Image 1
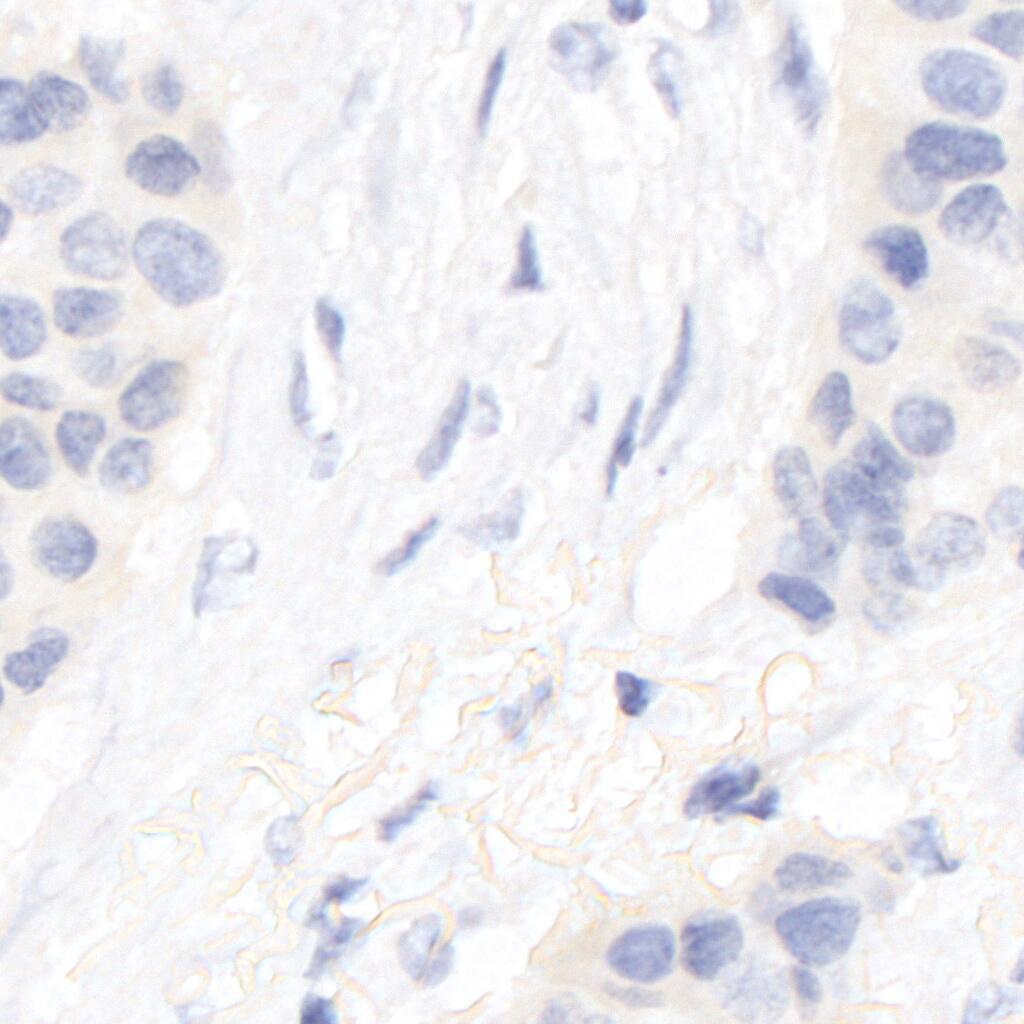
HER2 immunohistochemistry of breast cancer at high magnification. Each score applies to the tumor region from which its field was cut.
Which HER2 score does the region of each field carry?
HER2 score of the region: 0, negative.
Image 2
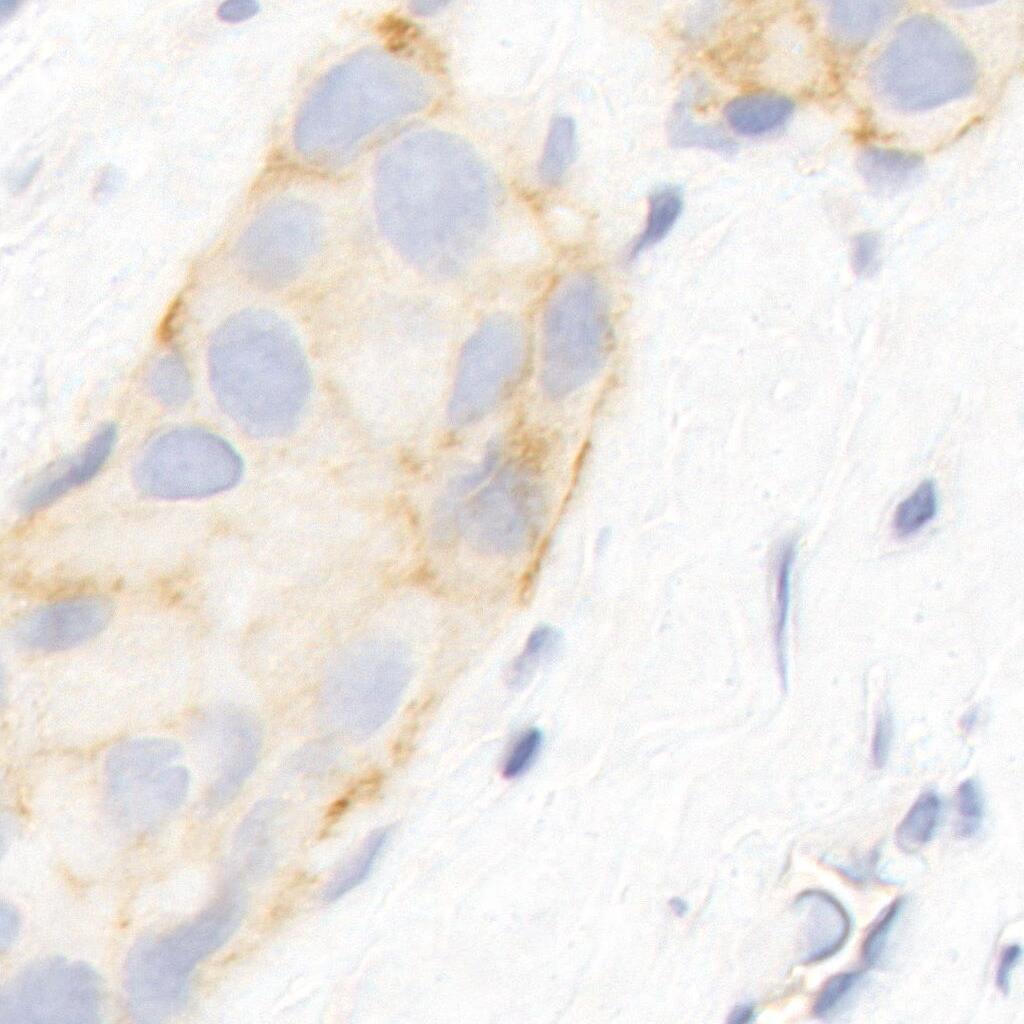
The region is negative for HER2 by immunohistochemistry (score 1+).
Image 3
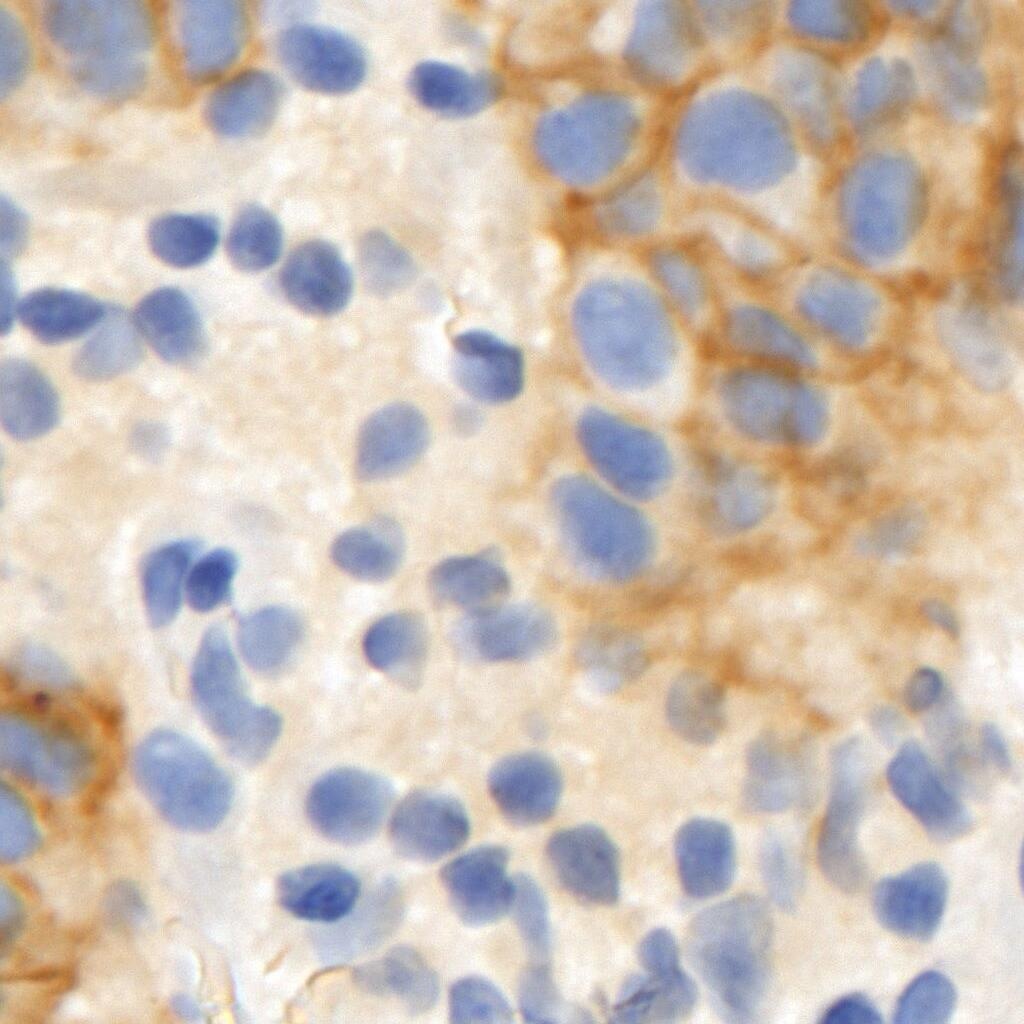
The region scores 2+, which is equivocal.
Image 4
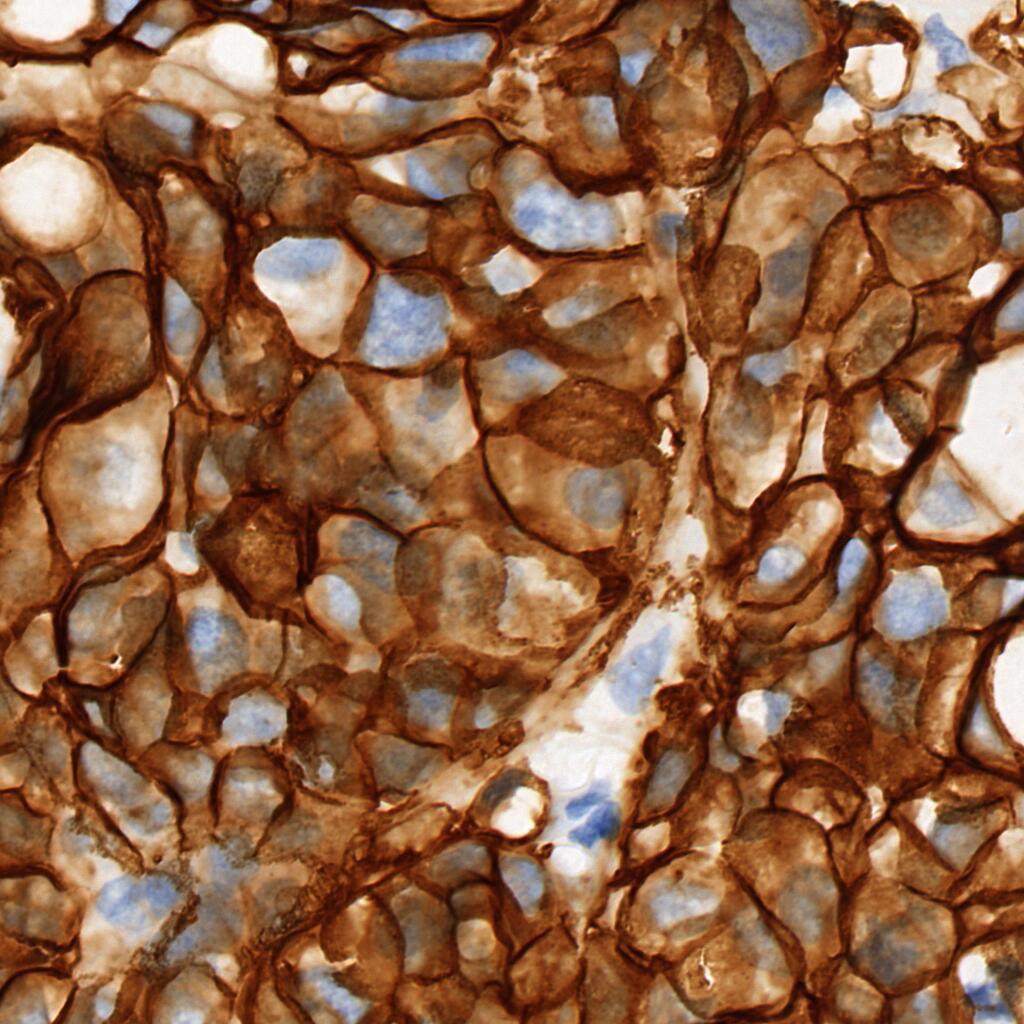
IHC score of the tumor region: 3+, positive. This score means intense, complete circumferential membrane staining in over 10% of tumor cells.